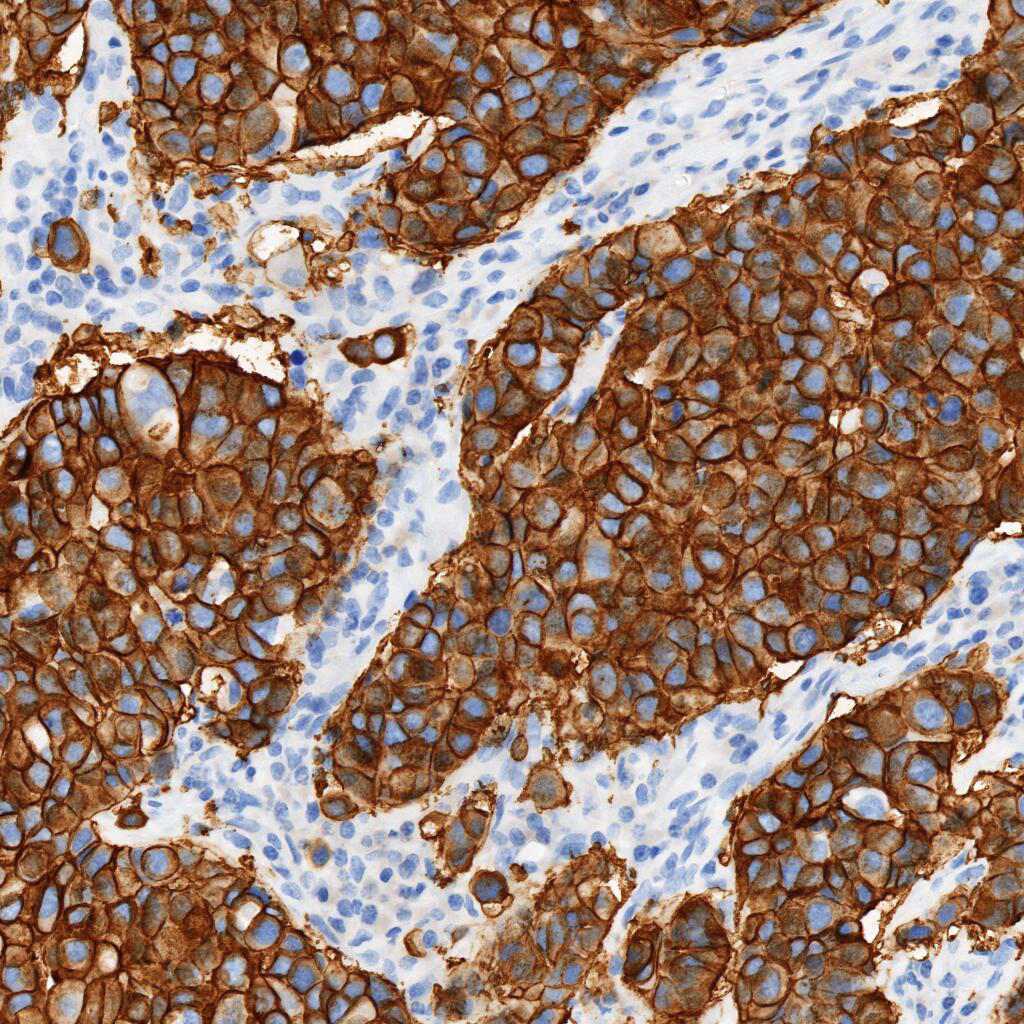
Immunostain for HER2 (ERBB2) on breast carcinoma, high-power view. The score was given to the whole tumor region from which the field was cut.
IHC score of the tumor region: 3+, positive.